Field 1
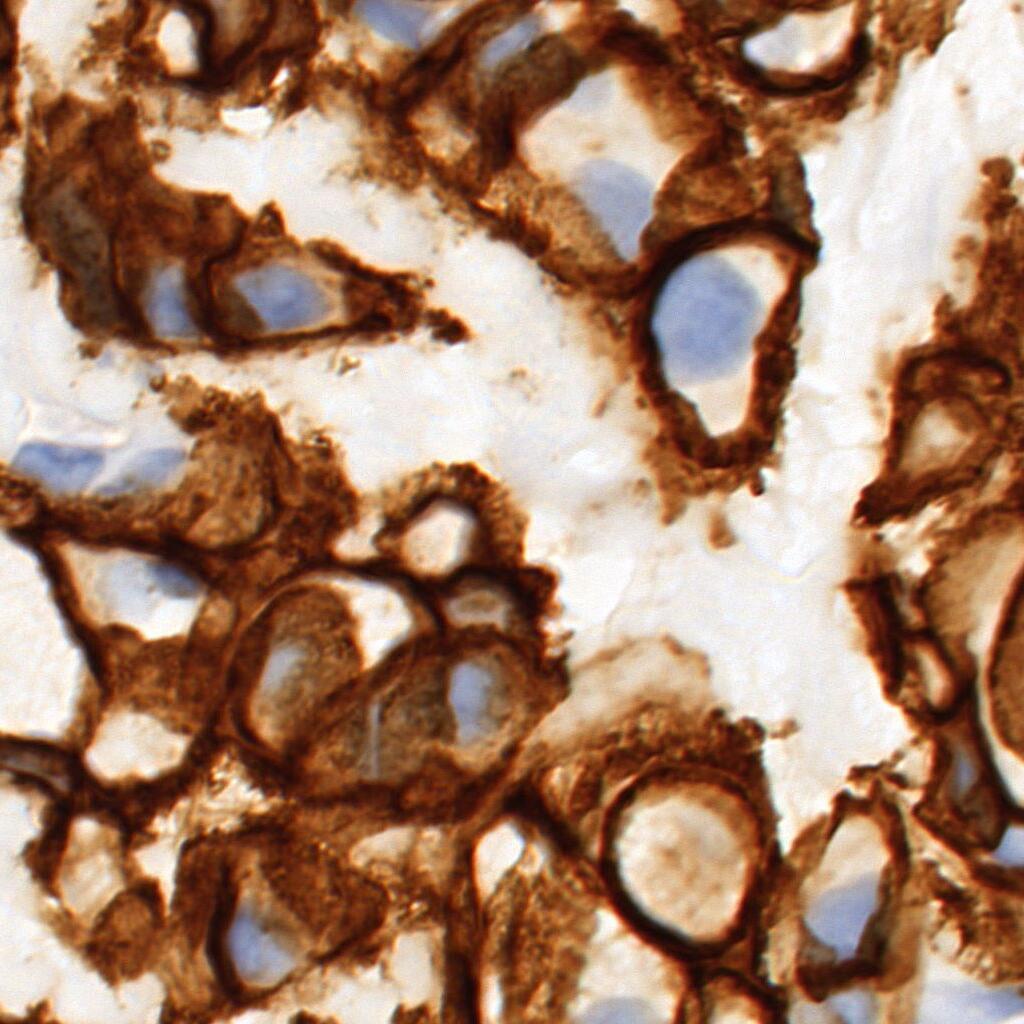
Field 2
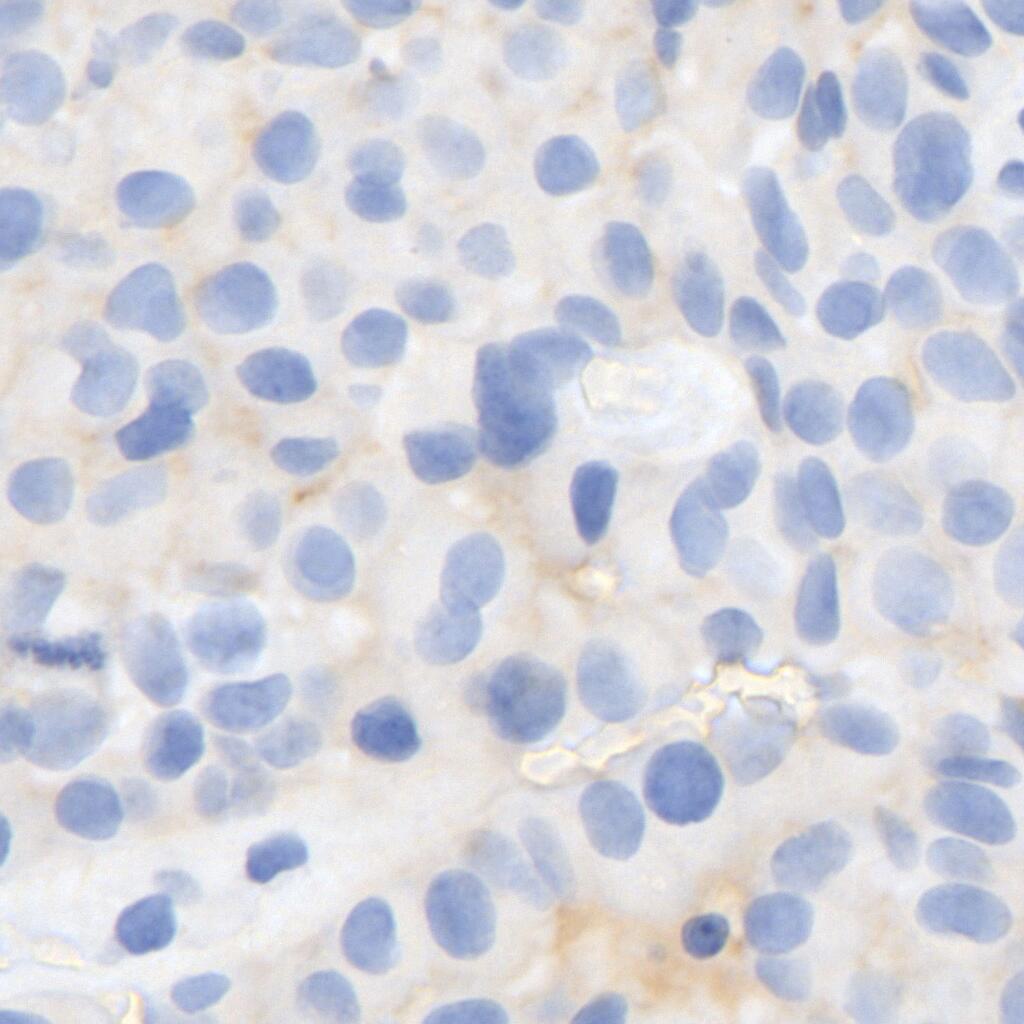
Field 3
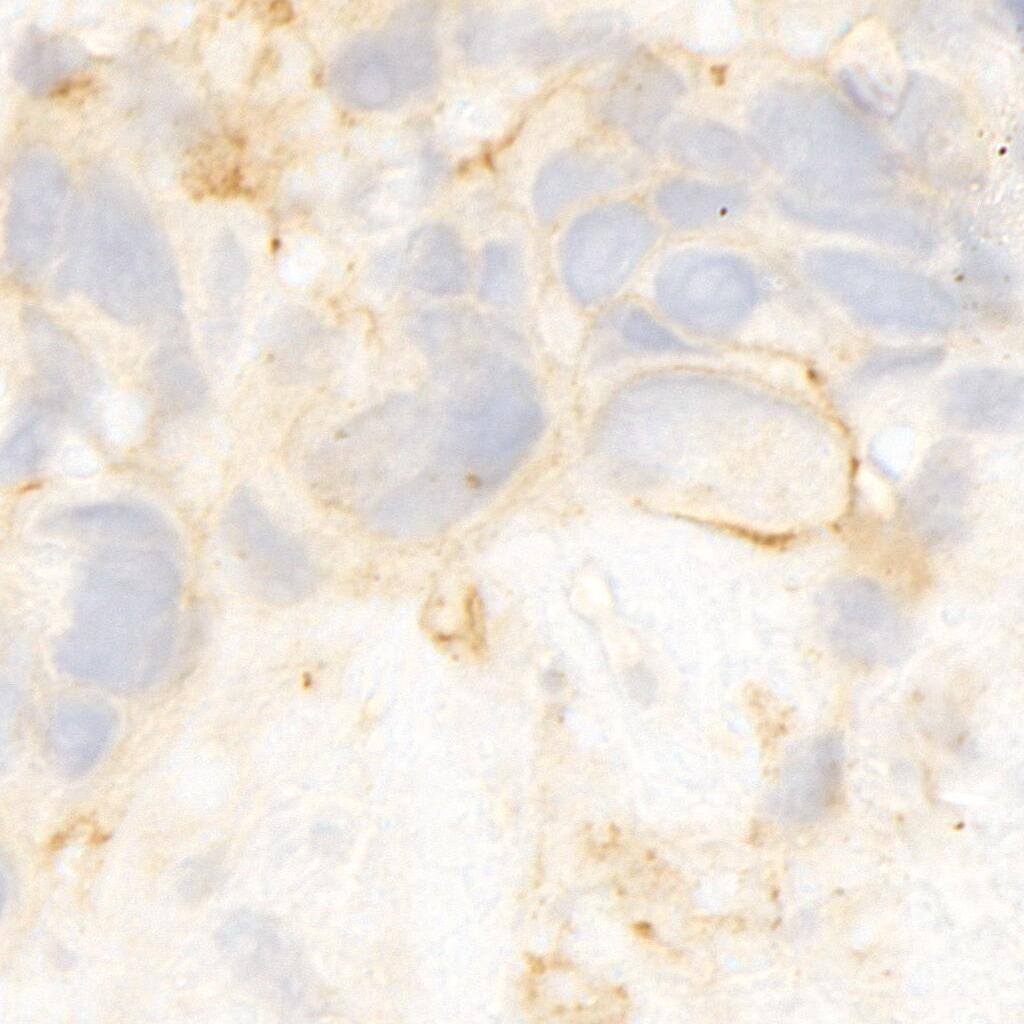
HER2 immunohistochemistry of breast cancer at high magnification.
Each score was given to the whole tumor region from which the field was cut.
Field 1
{"region_her2_ihc_score": "3+", "interpretation": "positive"}
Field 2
{"region_her2_ihc_score": "0", "interpretation": "negative"}
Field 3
{"region_her2_ihc_score": "1+", "interpretation": "negative"}